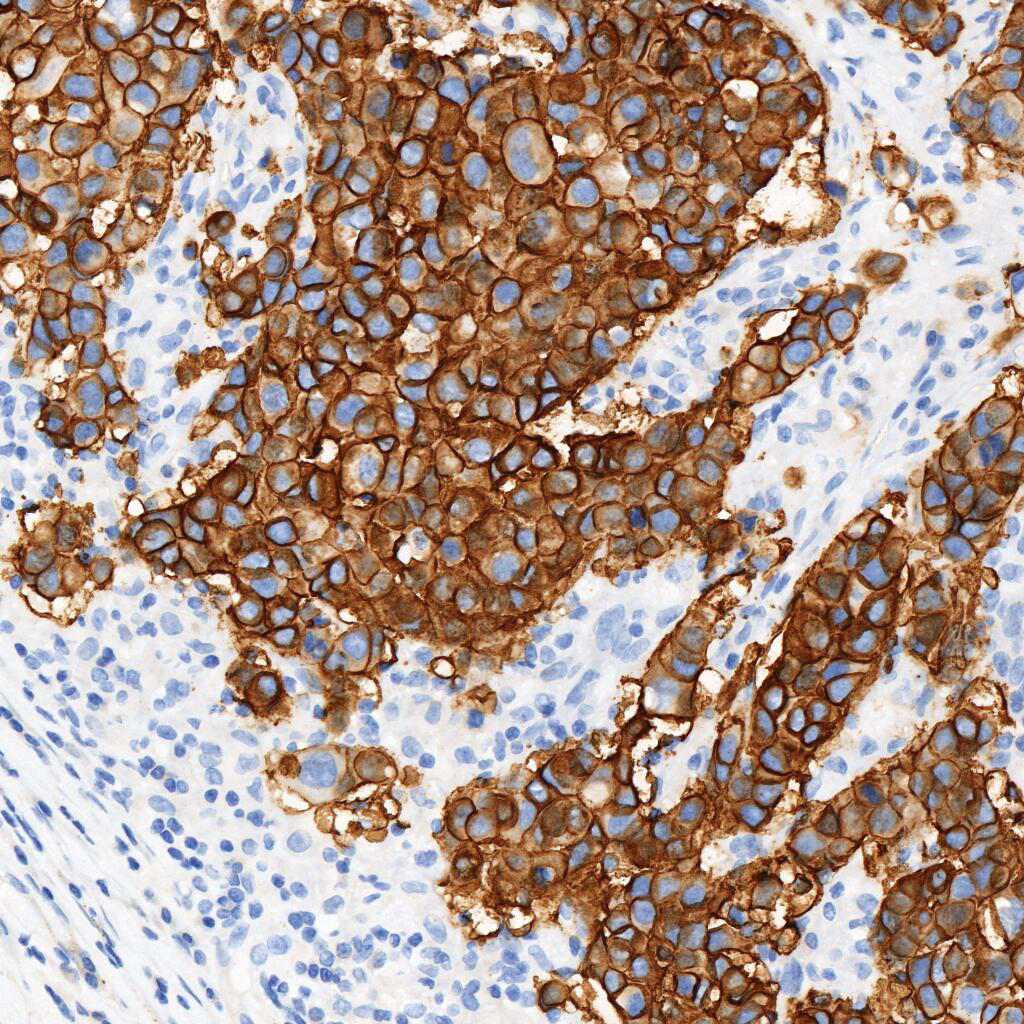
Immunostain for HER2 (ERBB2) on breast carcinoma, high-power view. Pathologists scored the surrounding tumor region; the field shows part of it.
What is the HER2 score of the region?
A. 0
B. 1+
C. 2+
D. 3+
D. 3+